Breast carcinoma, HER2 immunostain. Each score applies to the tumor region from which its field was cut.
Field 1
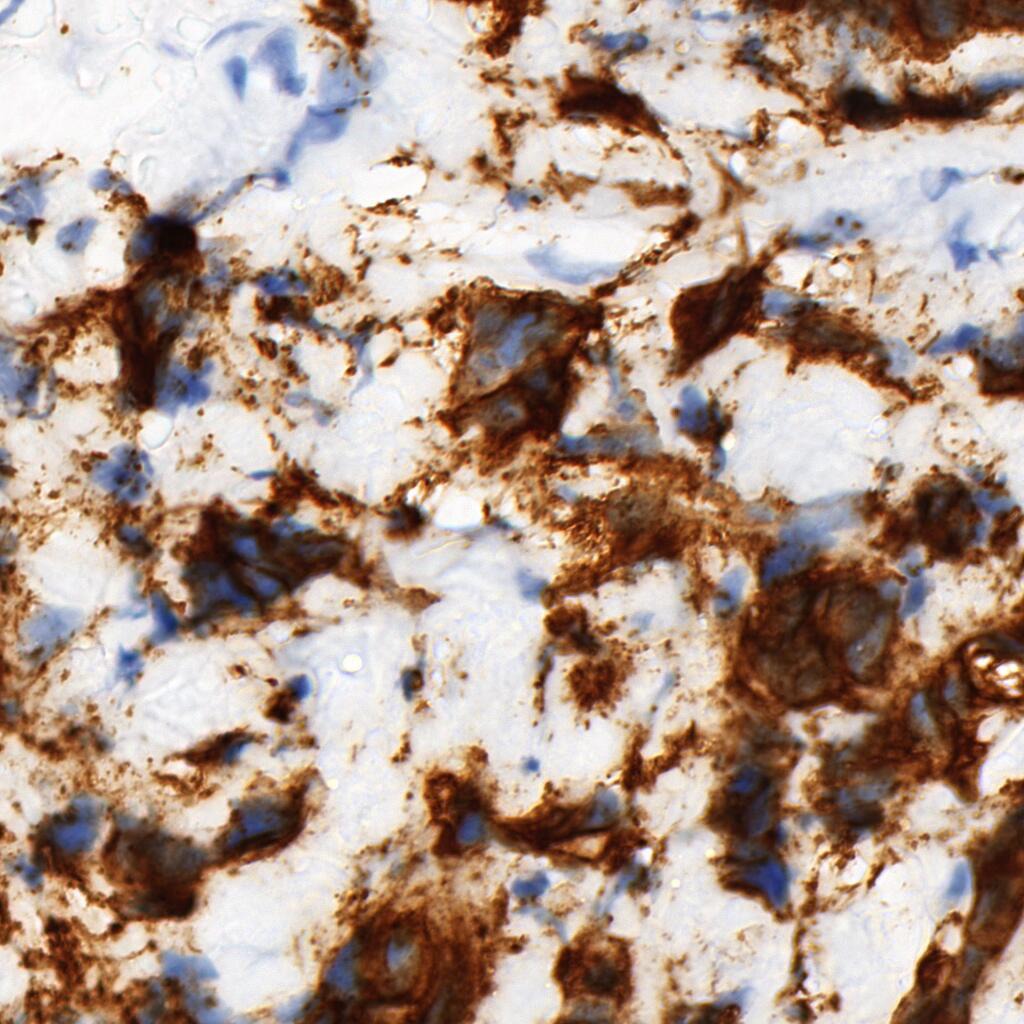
HER2 score of the region: 3+
Interpretation: positive
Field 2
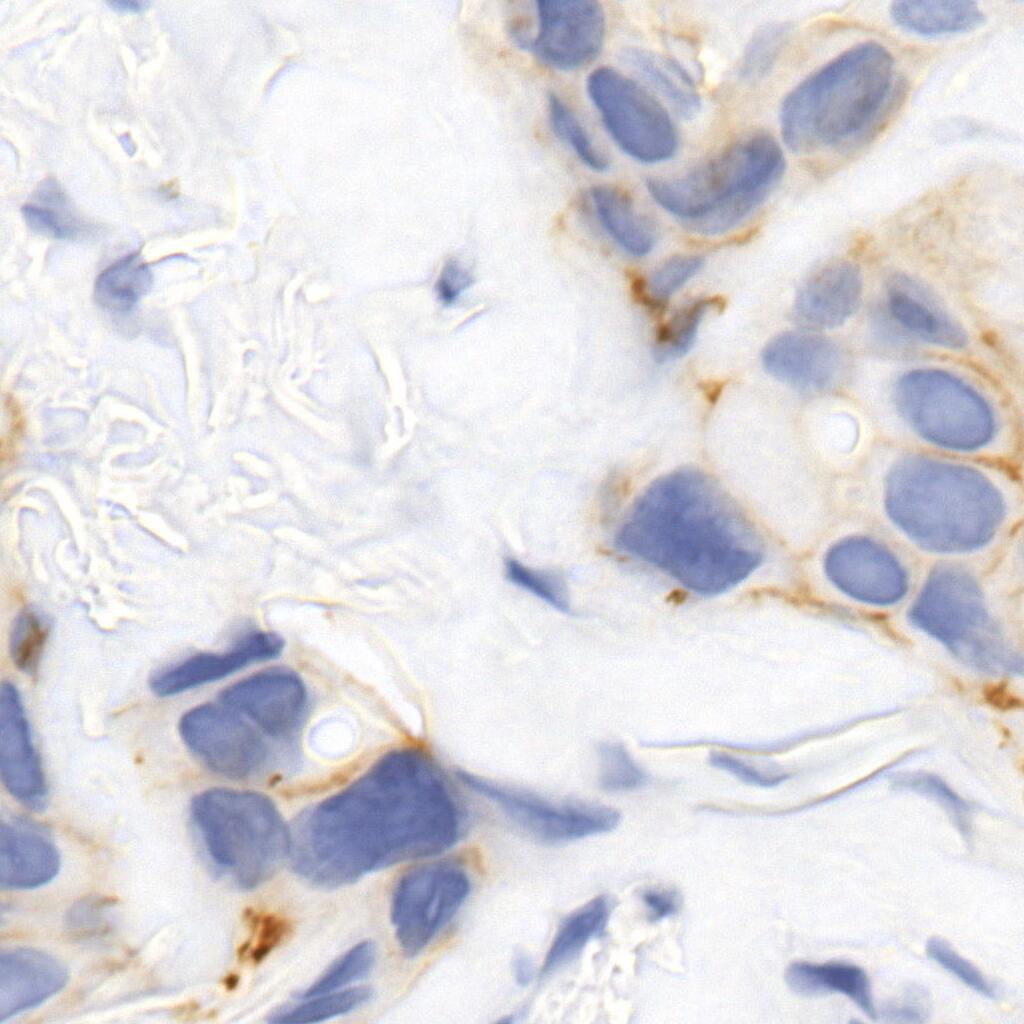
IHC score of the tumor region: 1+
Interpretation: negative
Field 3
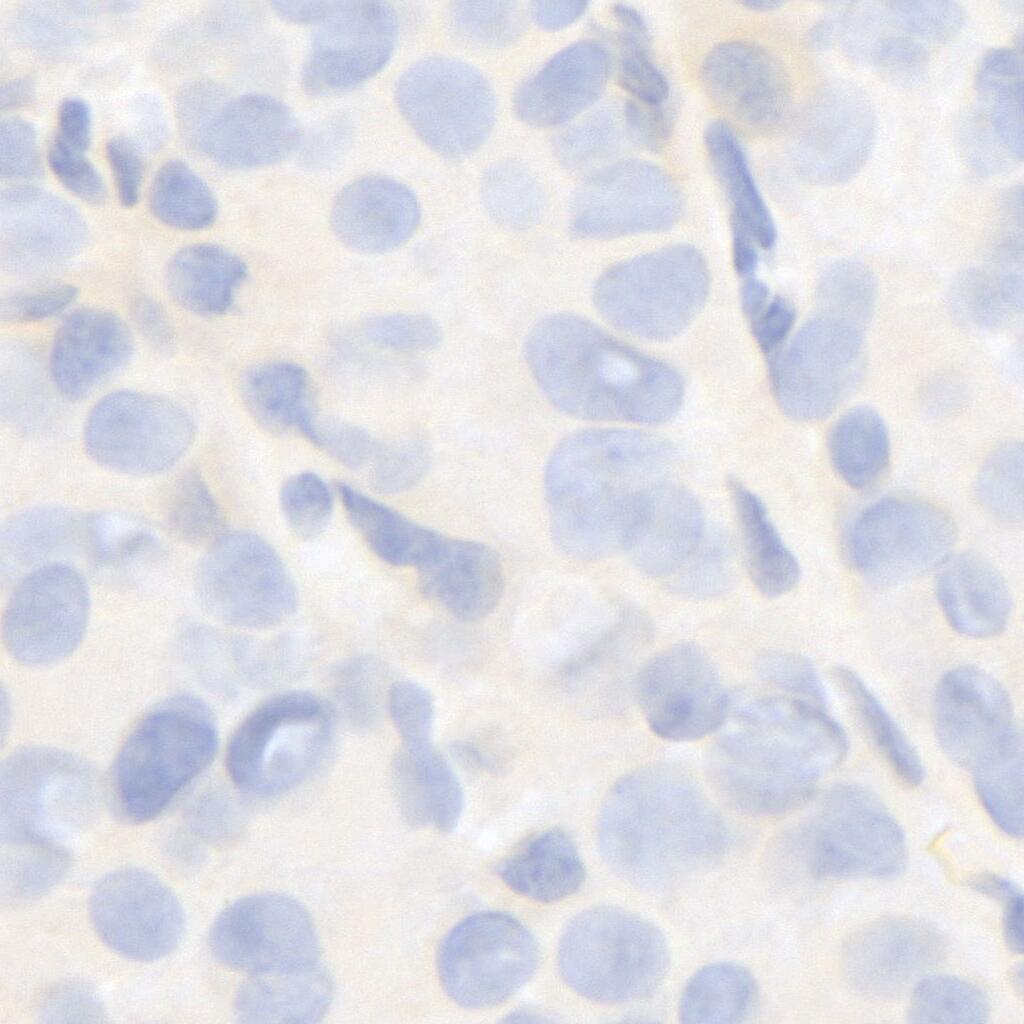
HER2 score of the region: 0
Interpretation: negative
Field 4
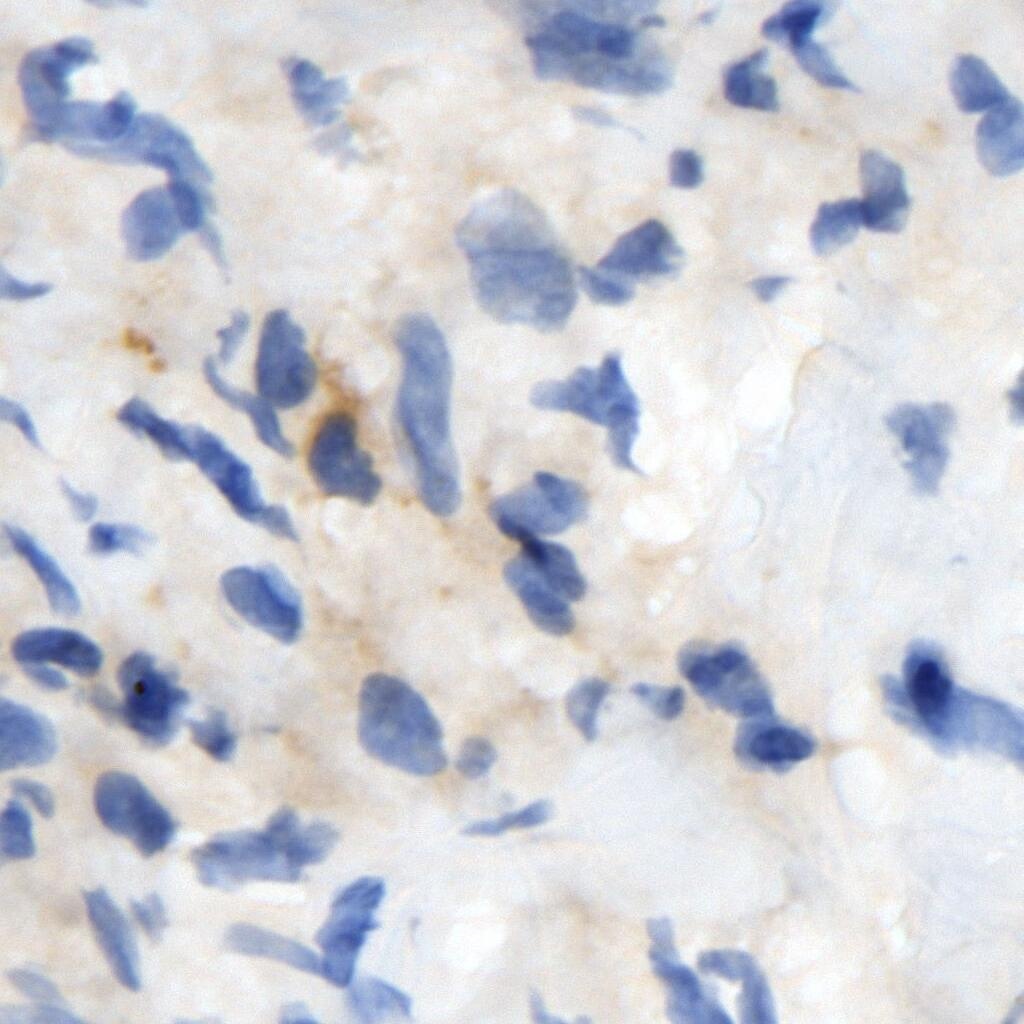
Region's HER2 IHC score: 0
Interpretation: negative